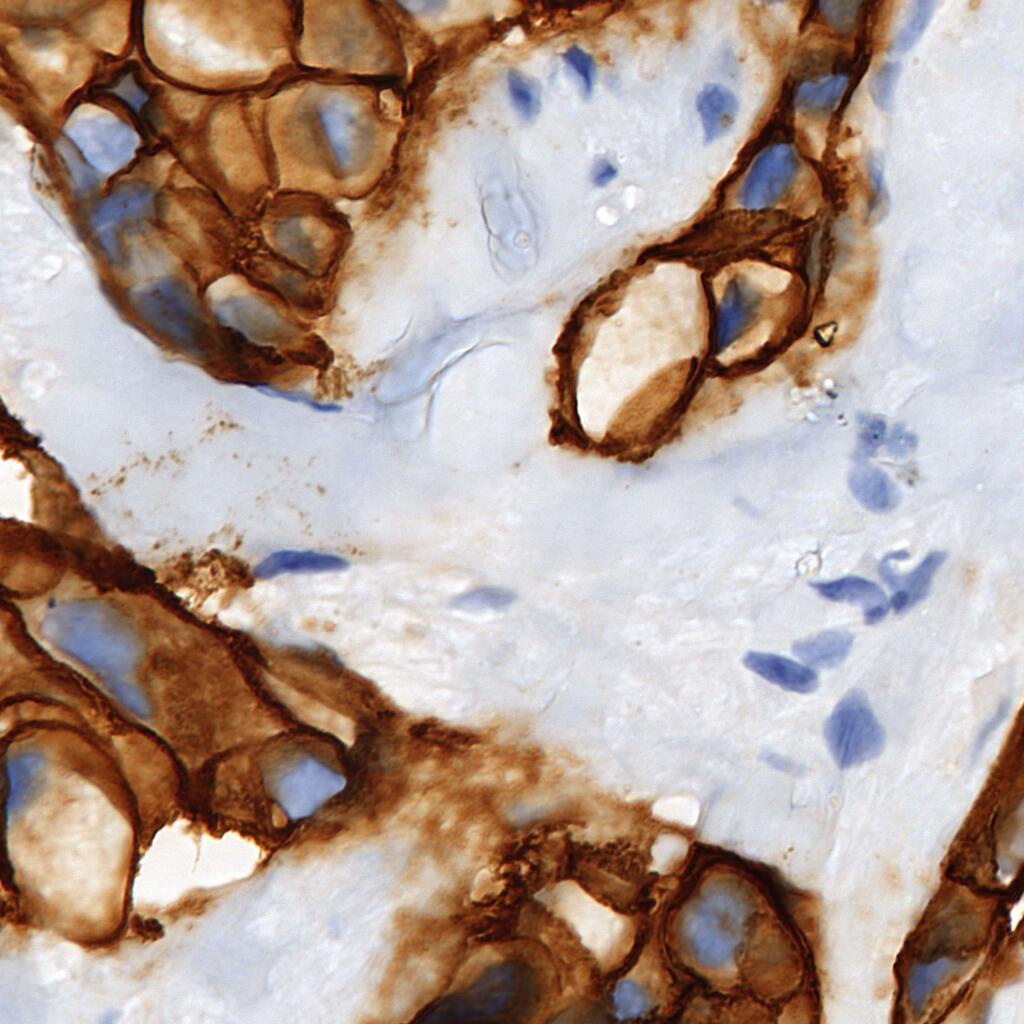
Immunostain for HER2 (ERBB2) on breast carcinoma, high-power view.
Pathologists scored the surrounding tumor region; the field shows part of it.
{"region_her2_score": "3+", "interpretation": "positive"}